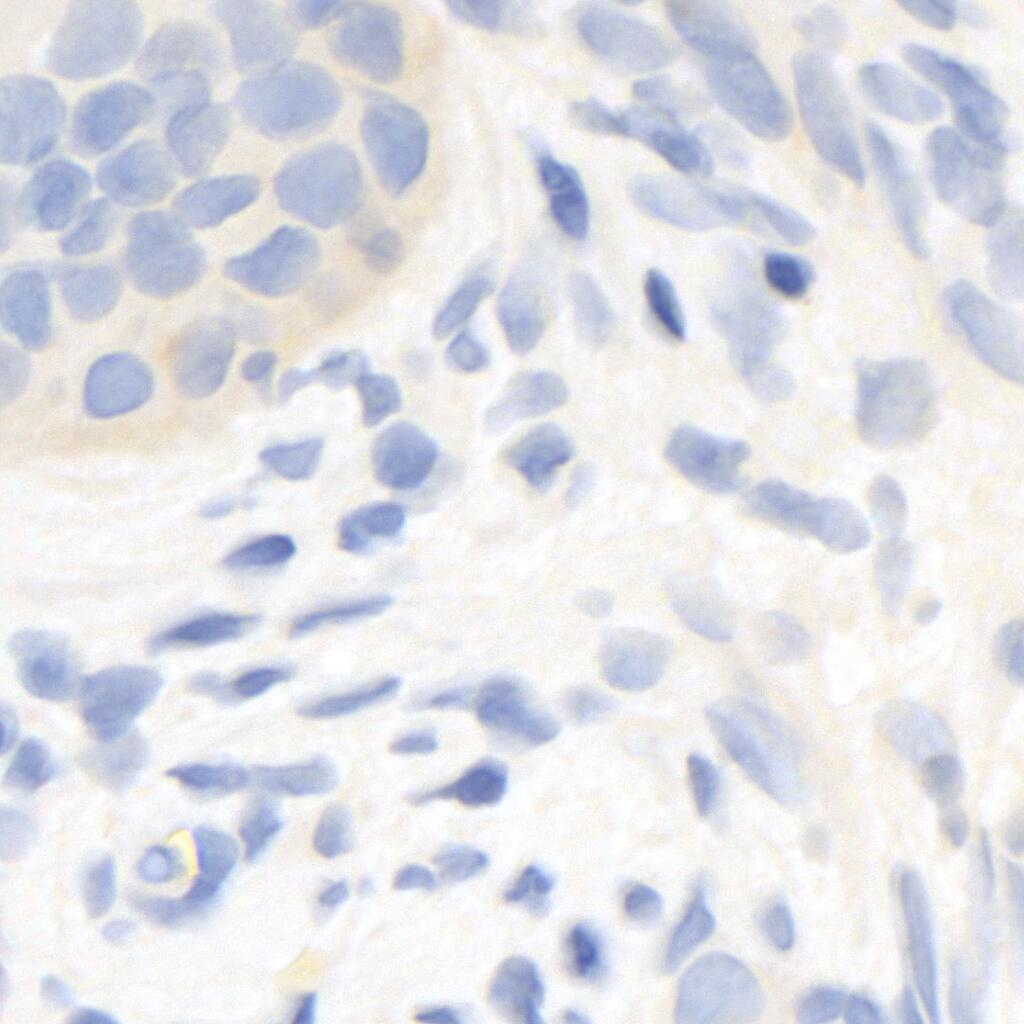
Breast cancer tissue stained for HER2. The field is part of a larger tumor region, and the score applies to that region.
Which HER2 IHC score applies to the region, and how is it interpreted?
HER2 score of the region: 0 (negative).